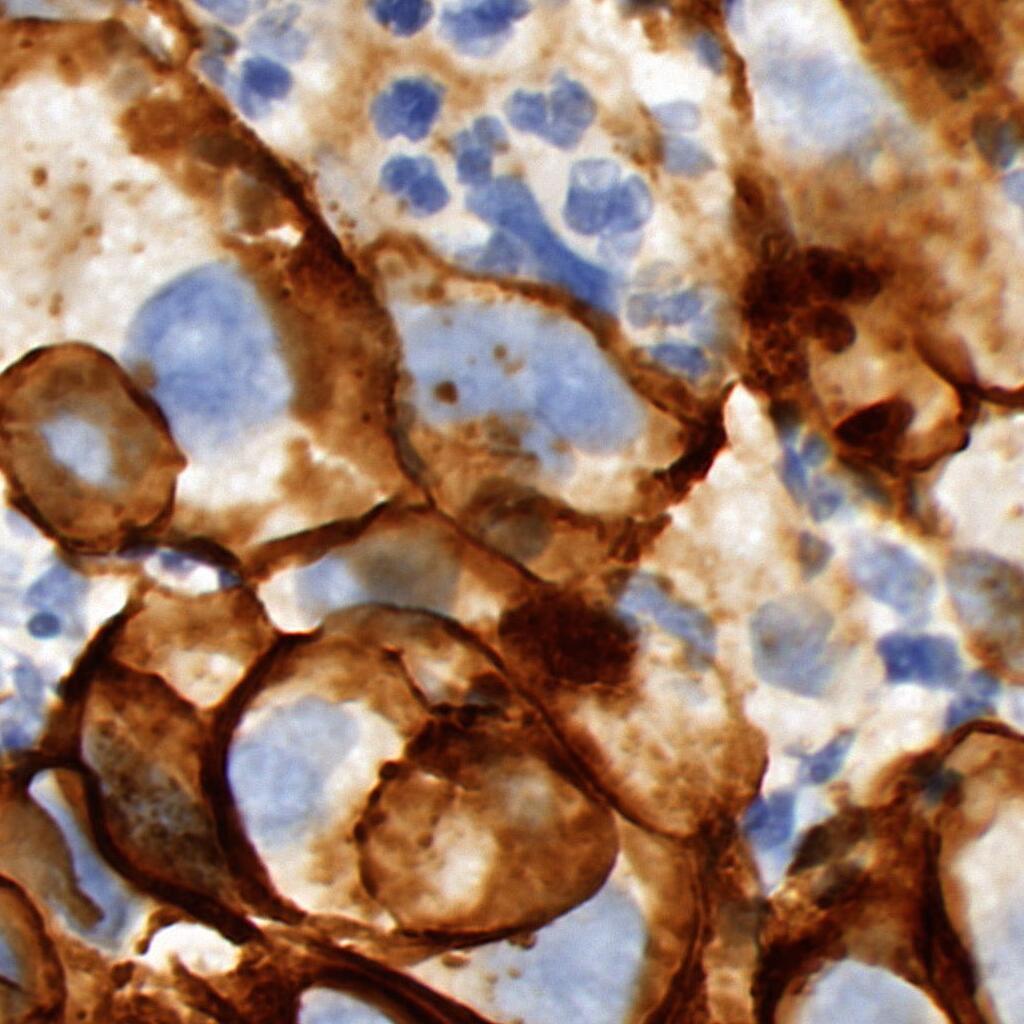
HER2 immunohistochemistry of breast cancer at high magnification.
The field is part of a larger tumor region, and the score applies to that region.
Region's HER2 IHC score: 3+, positive.